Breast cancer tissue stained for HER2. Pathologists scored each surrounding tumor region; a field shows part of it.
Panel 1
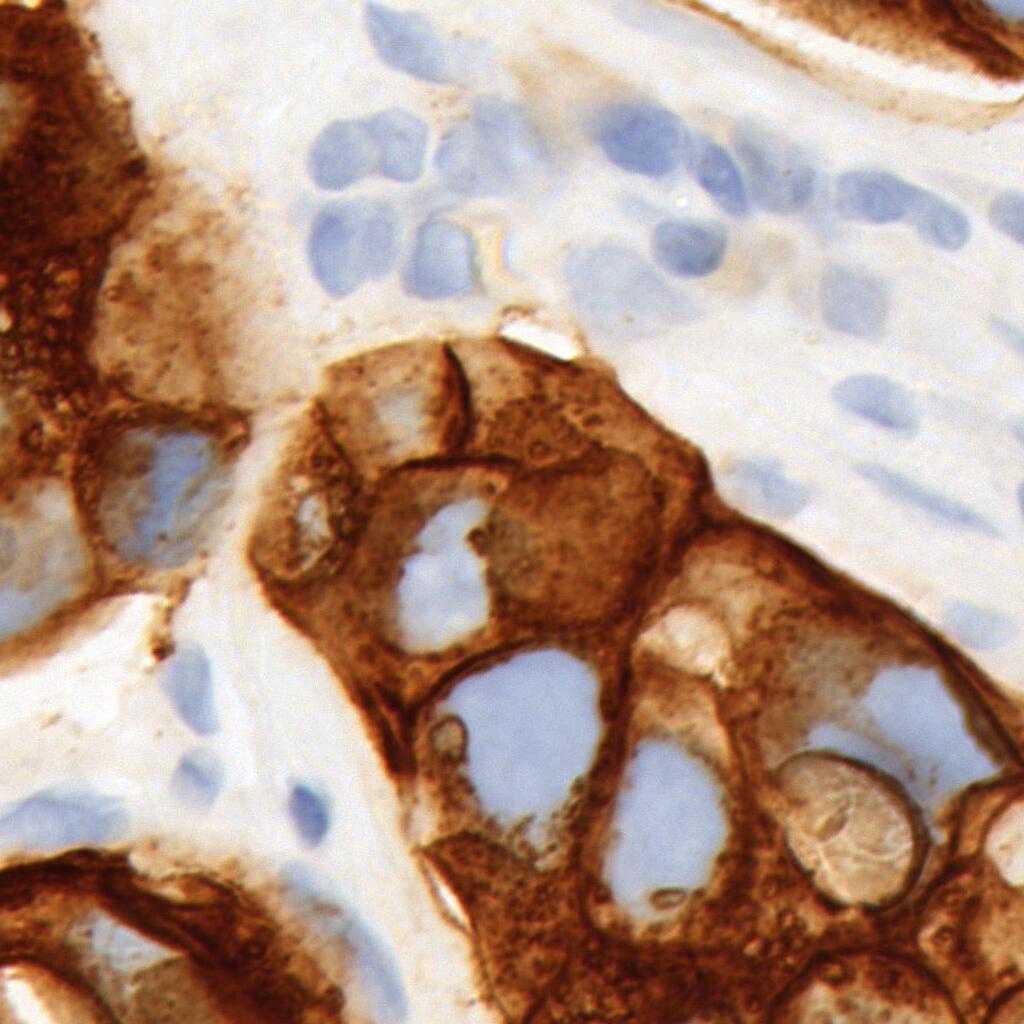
{"region_her2_ihc_score": "3+", "interpretation": "positive"}
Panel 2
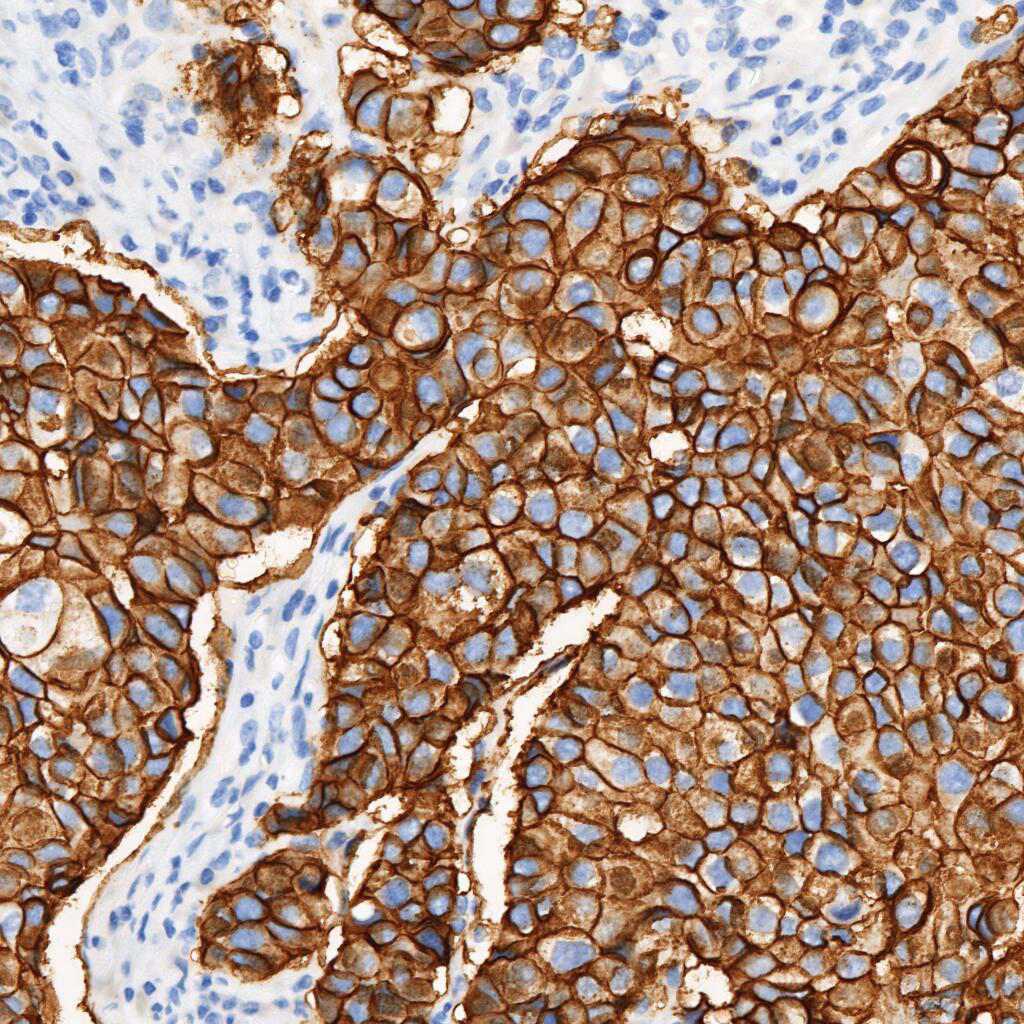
{"region_her2_ihc_score": "3+", "interpretation": "positive"}
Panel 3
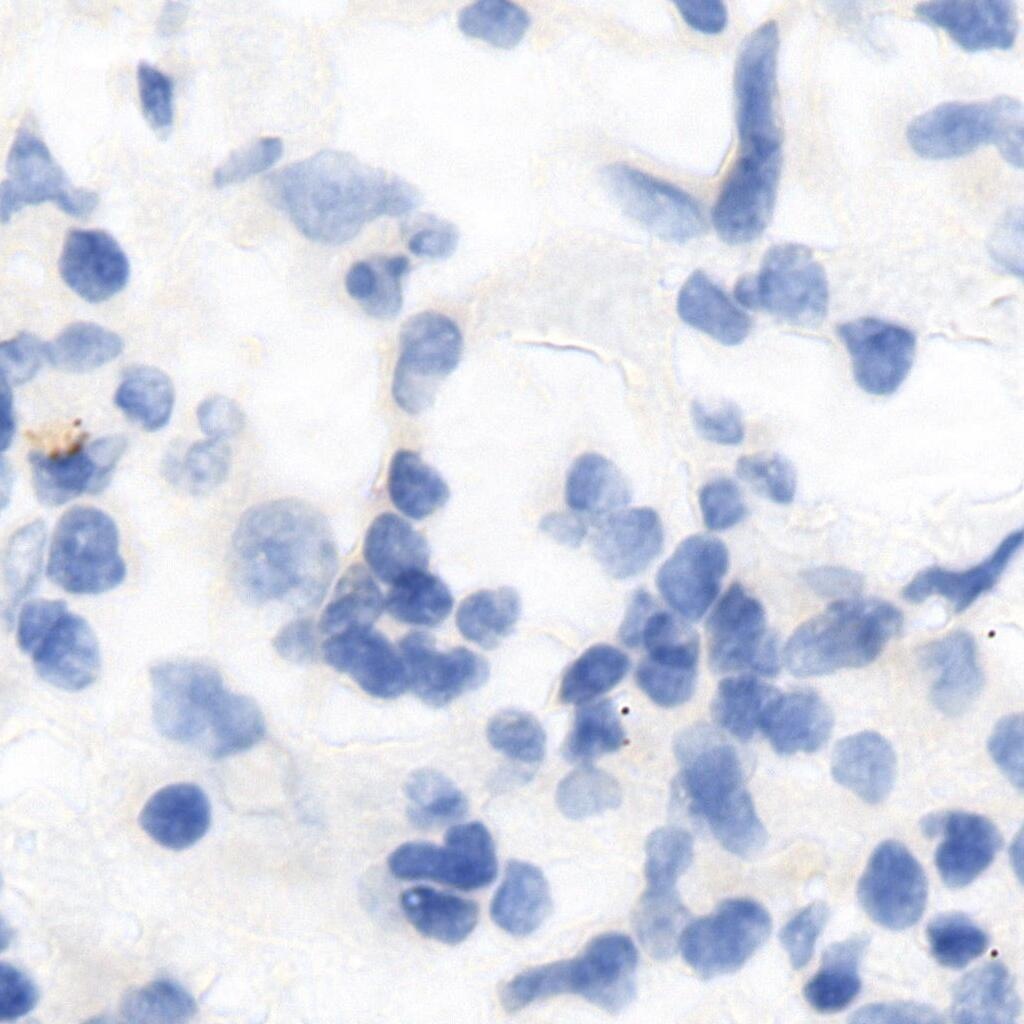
{"region_her2_score": "0", "interpretation": "negative"}